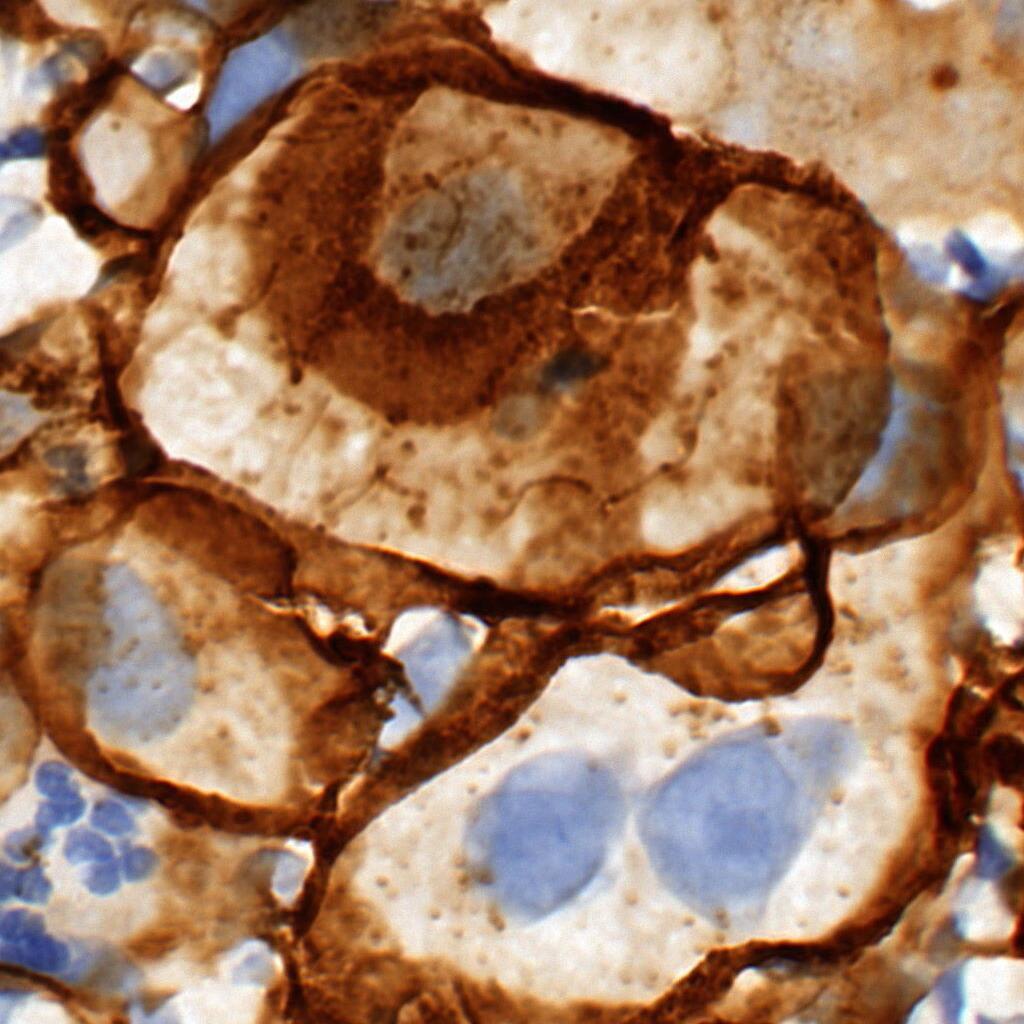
Immunostain for HER2 (ERBB2) on breast carcinoma, high-power view.
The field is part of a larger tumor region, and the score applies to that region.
Region's HER2 IHC score: 3+
Interpretation: positive